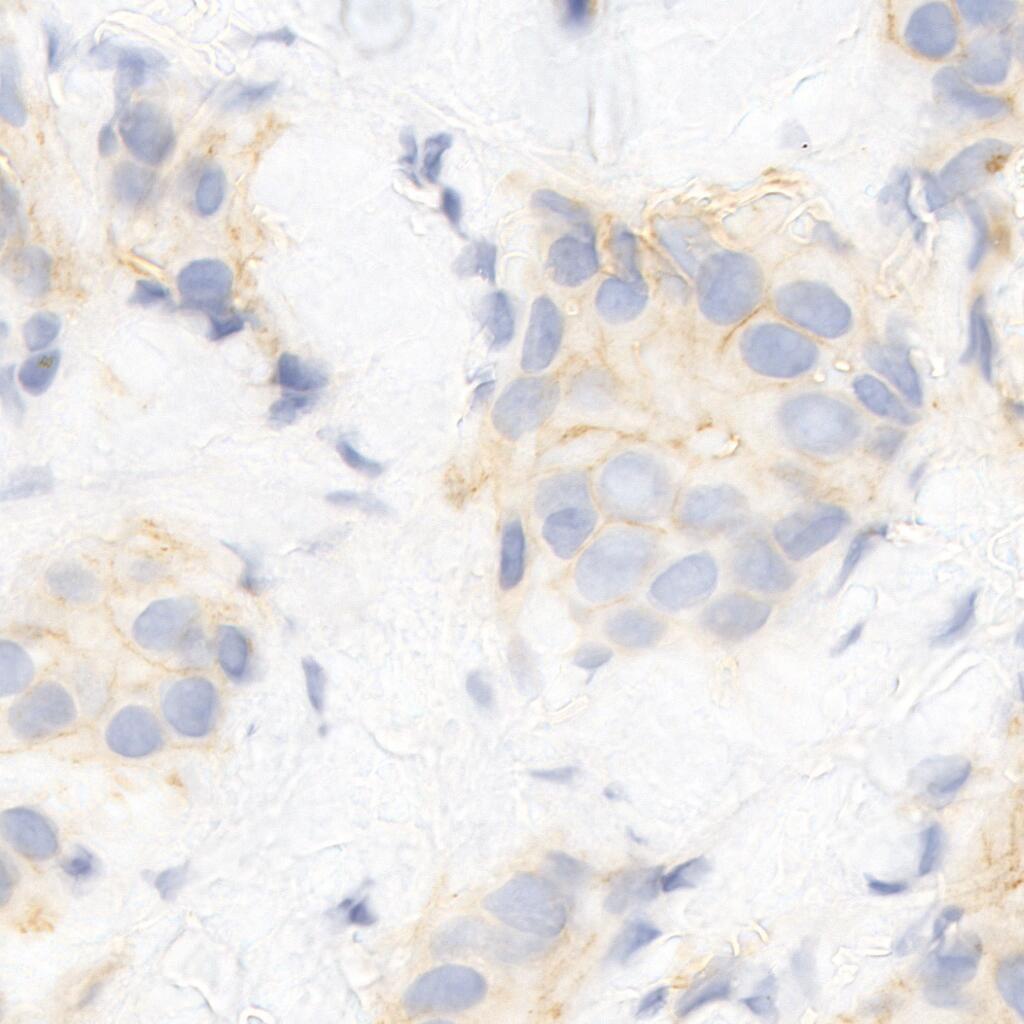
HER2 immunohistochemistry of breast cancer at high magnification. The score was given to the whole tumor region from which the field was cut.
{"region_her2_ihc_score": "1+", "interpretation": "negative"}